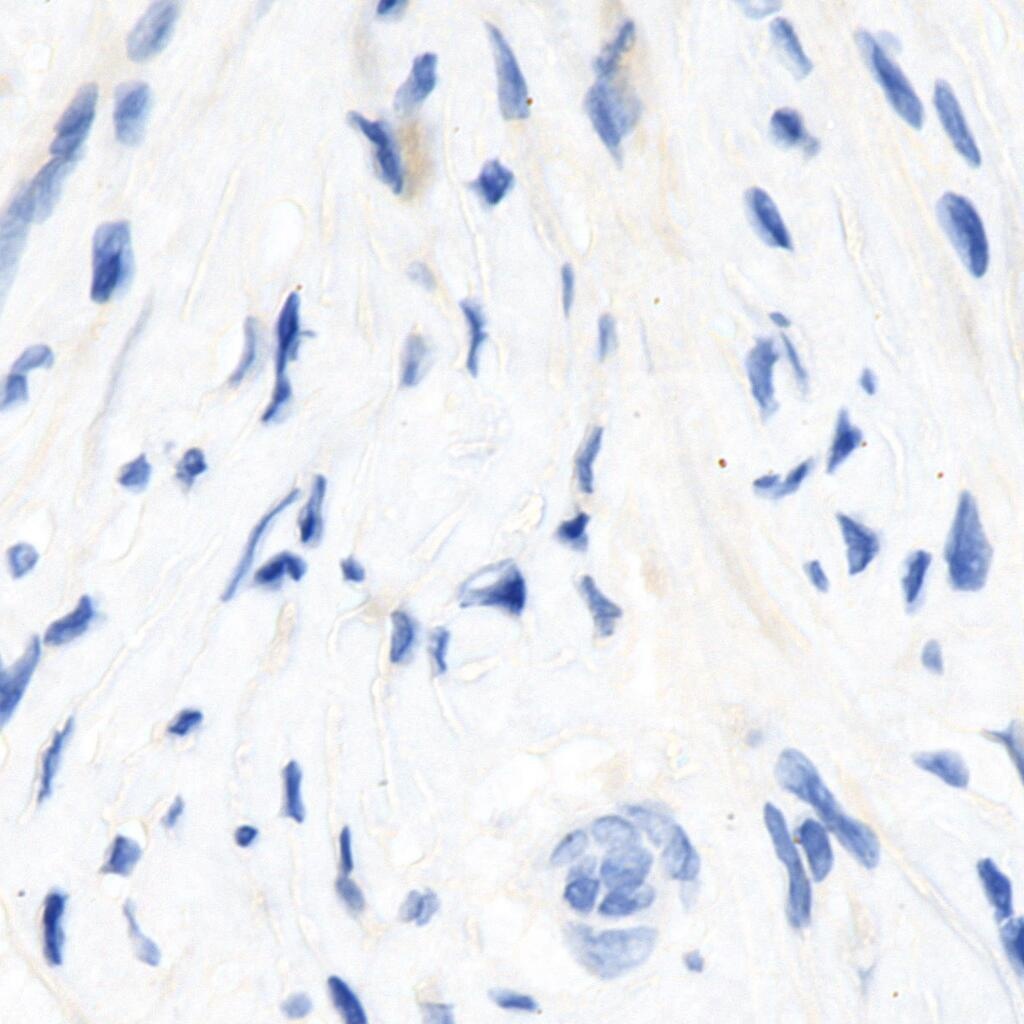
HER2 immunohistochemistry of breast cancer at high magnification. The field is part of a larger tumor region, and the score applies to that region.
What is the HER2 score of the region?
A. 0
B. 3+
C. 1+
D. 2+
A. 0